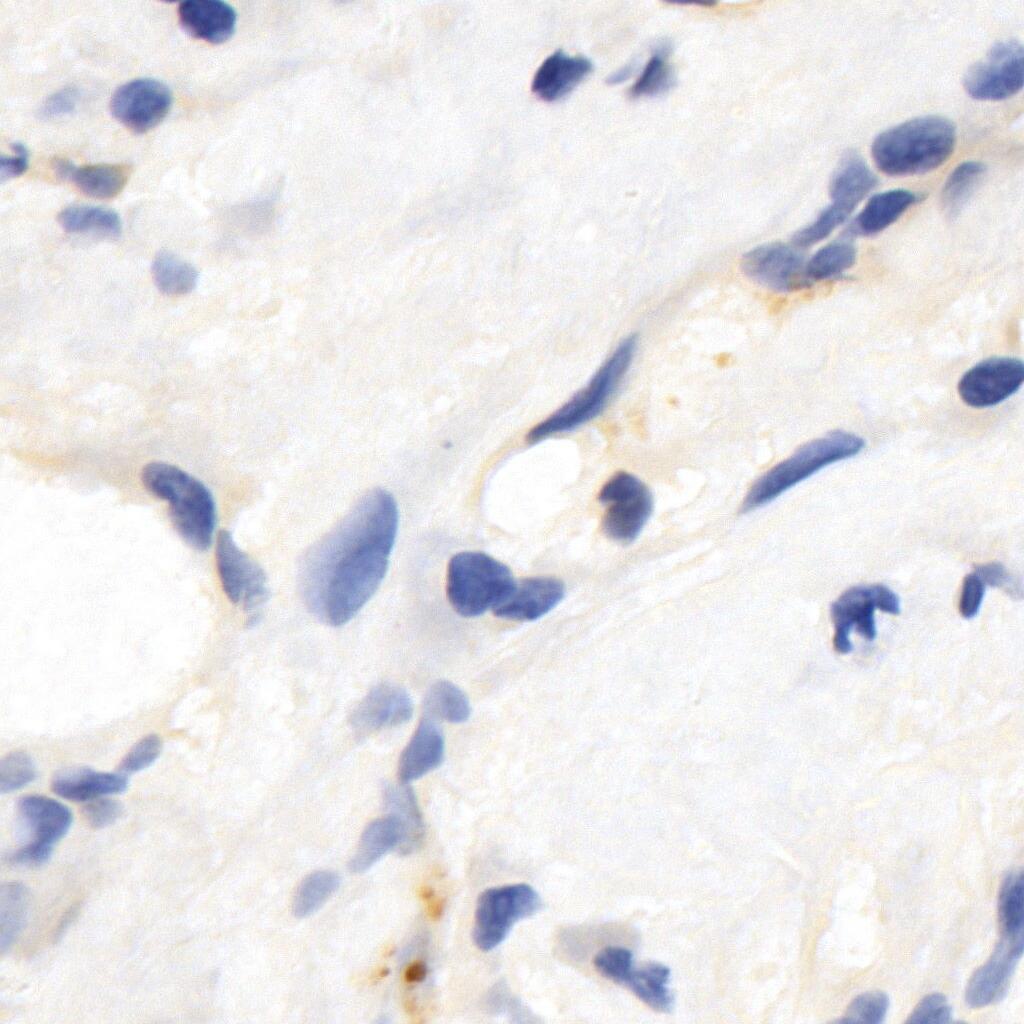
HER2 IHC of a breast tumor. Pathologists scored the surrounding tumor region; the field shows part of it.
HER2 score of the region: 0
Interpretation: negative